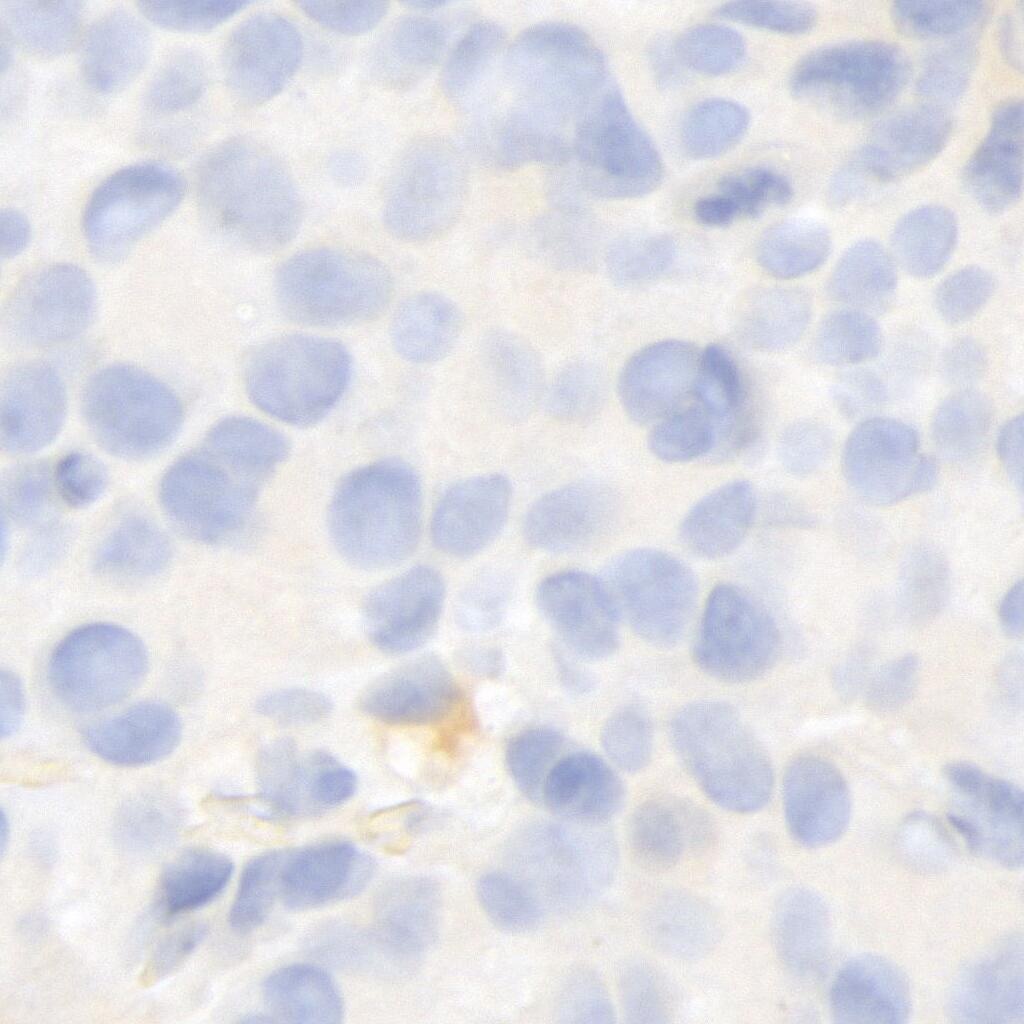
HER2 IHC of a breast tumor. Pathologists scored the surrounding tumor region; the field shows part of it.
Region's HER2 IHC score: 0
Interpretation: negative